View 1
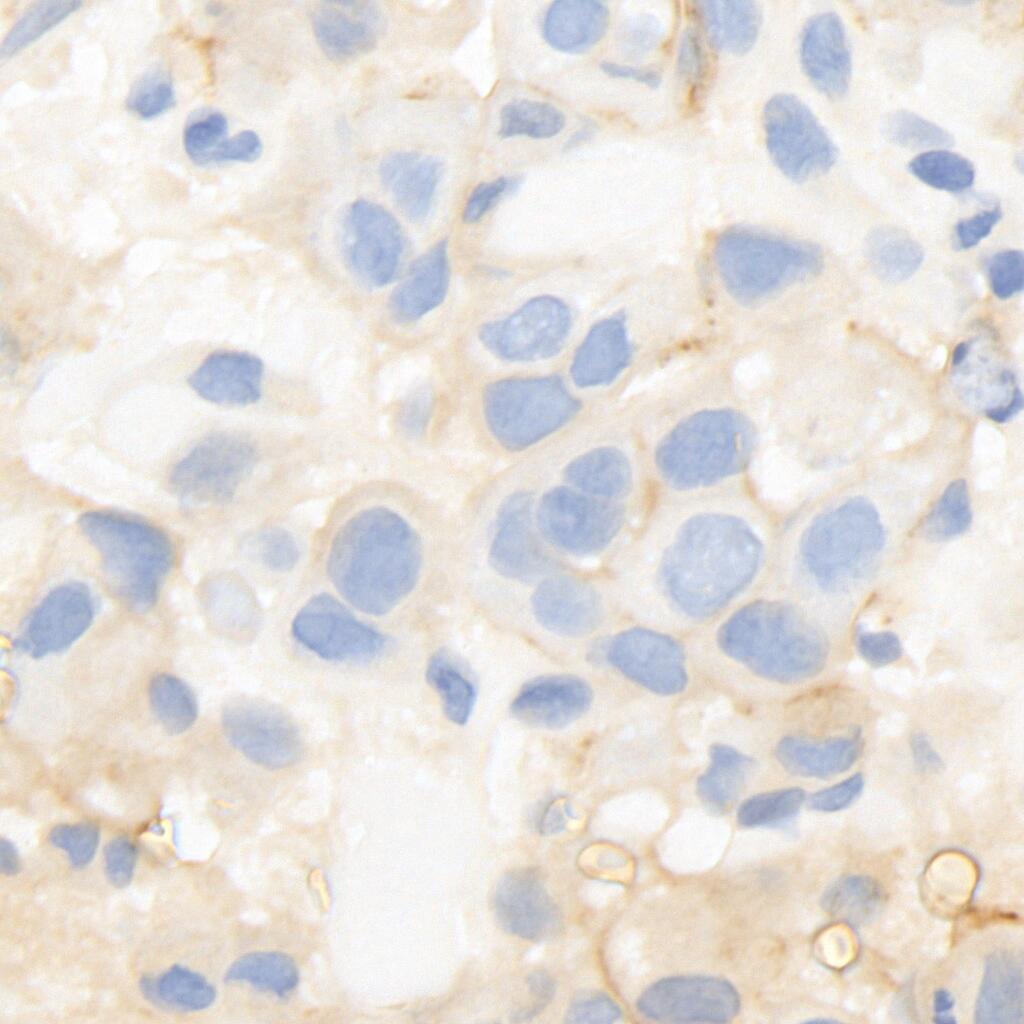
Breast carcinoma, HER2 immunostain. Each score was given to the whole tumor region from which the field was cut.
{"region_her2_score": "1+", "interpretation": "negative"}
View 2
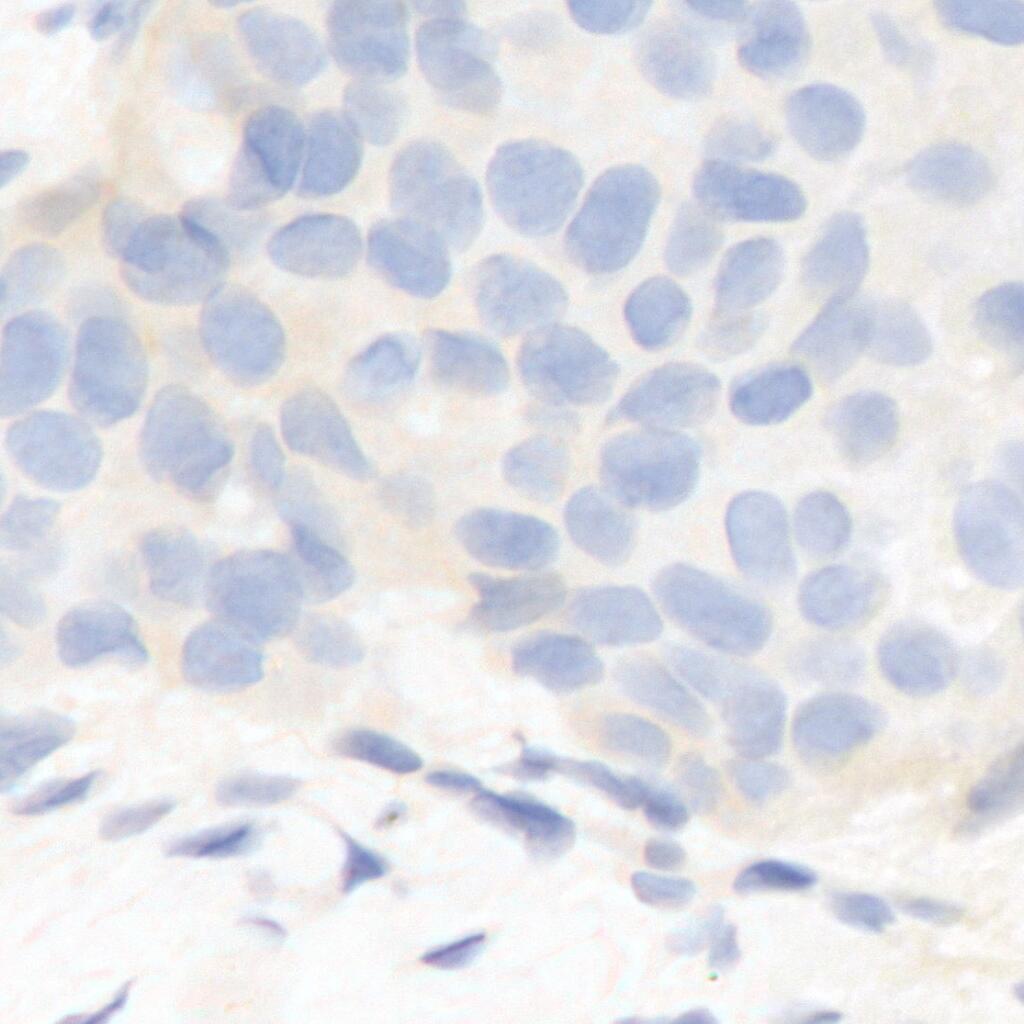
{"region_her2_ihc_score": "0", "interpretation": "negative"}
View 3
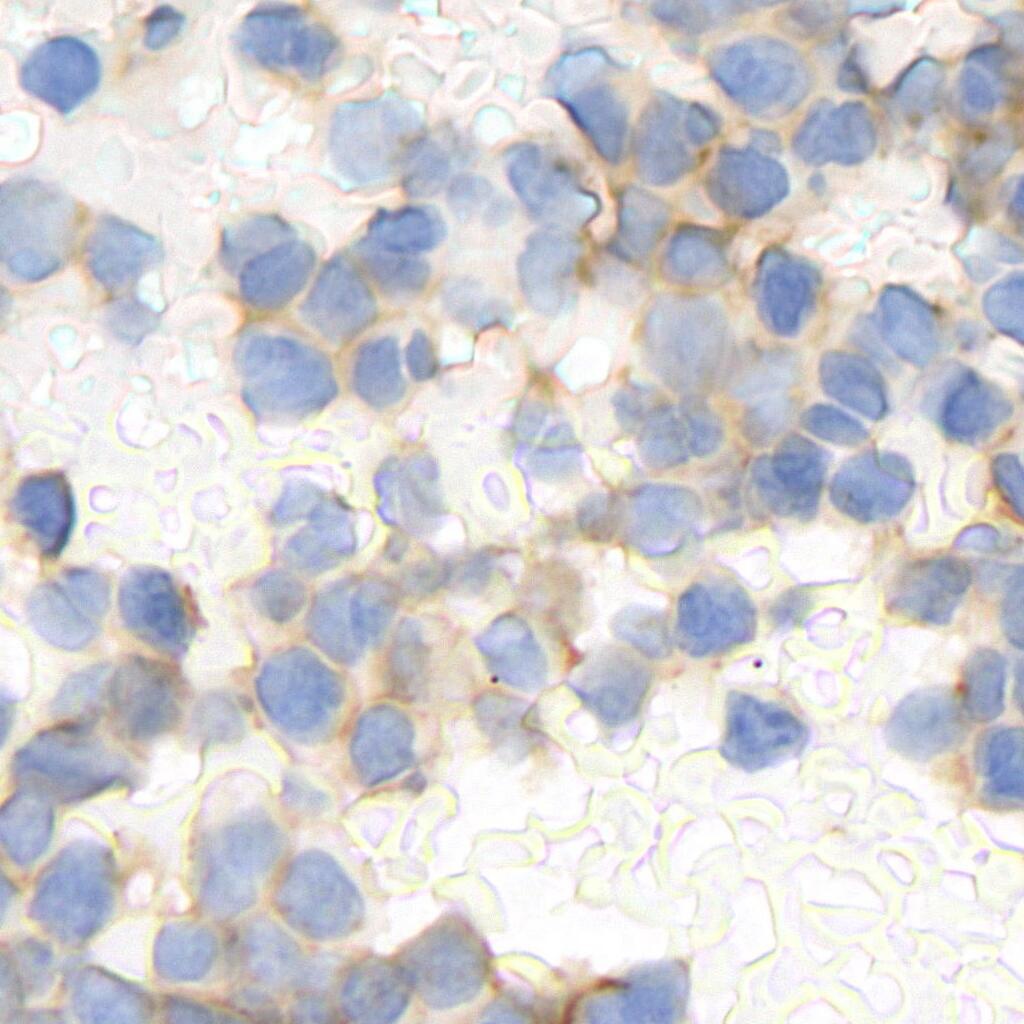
{"region_her2_ihc_score": "1+", "interpretation": "negative"}
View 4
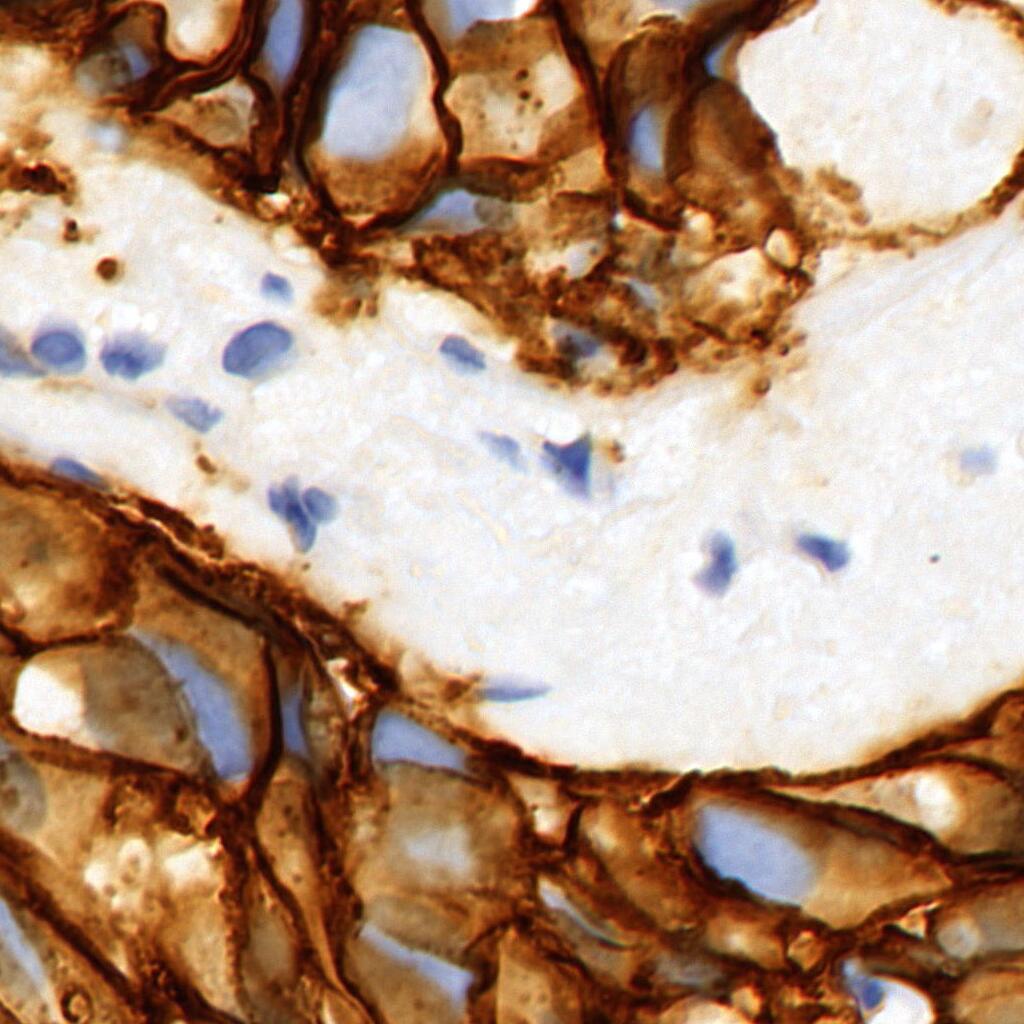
{"region_her2_score": "3+", "interpretation": "positive"}